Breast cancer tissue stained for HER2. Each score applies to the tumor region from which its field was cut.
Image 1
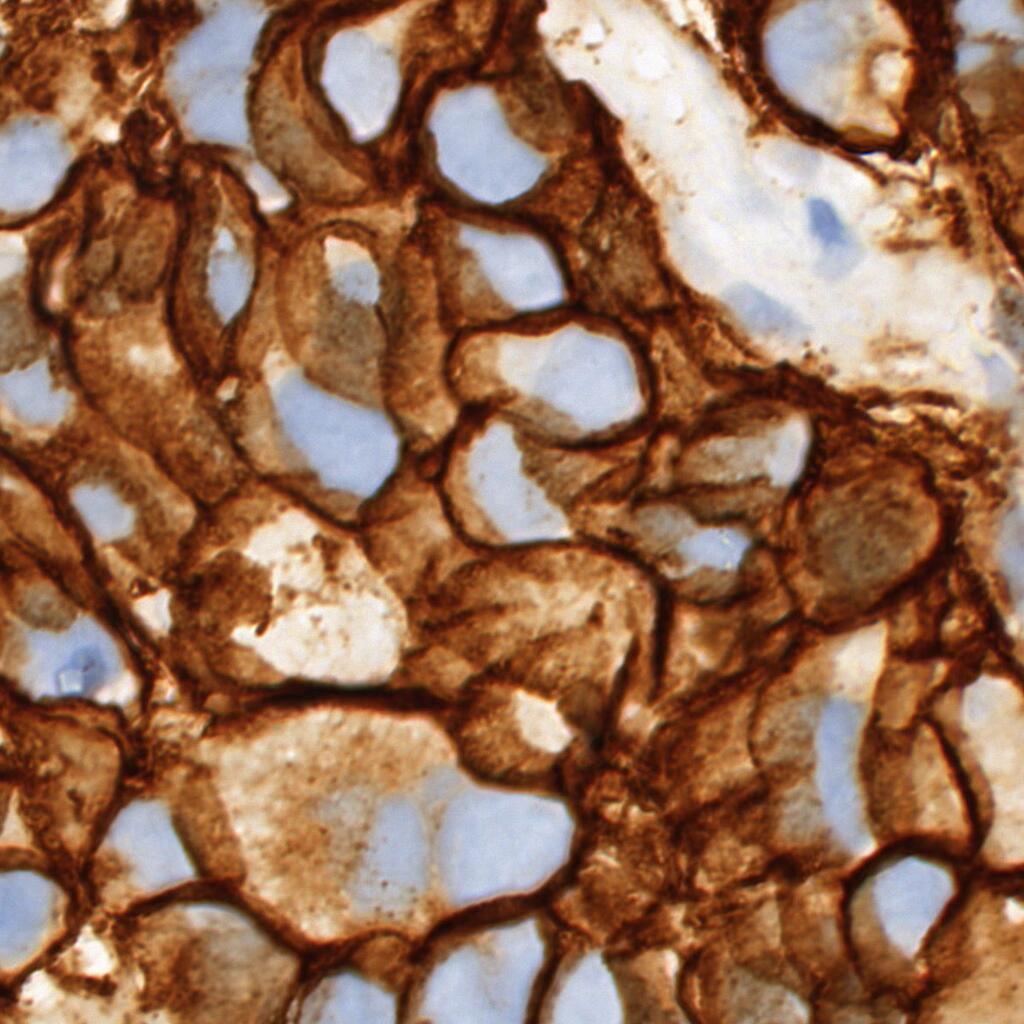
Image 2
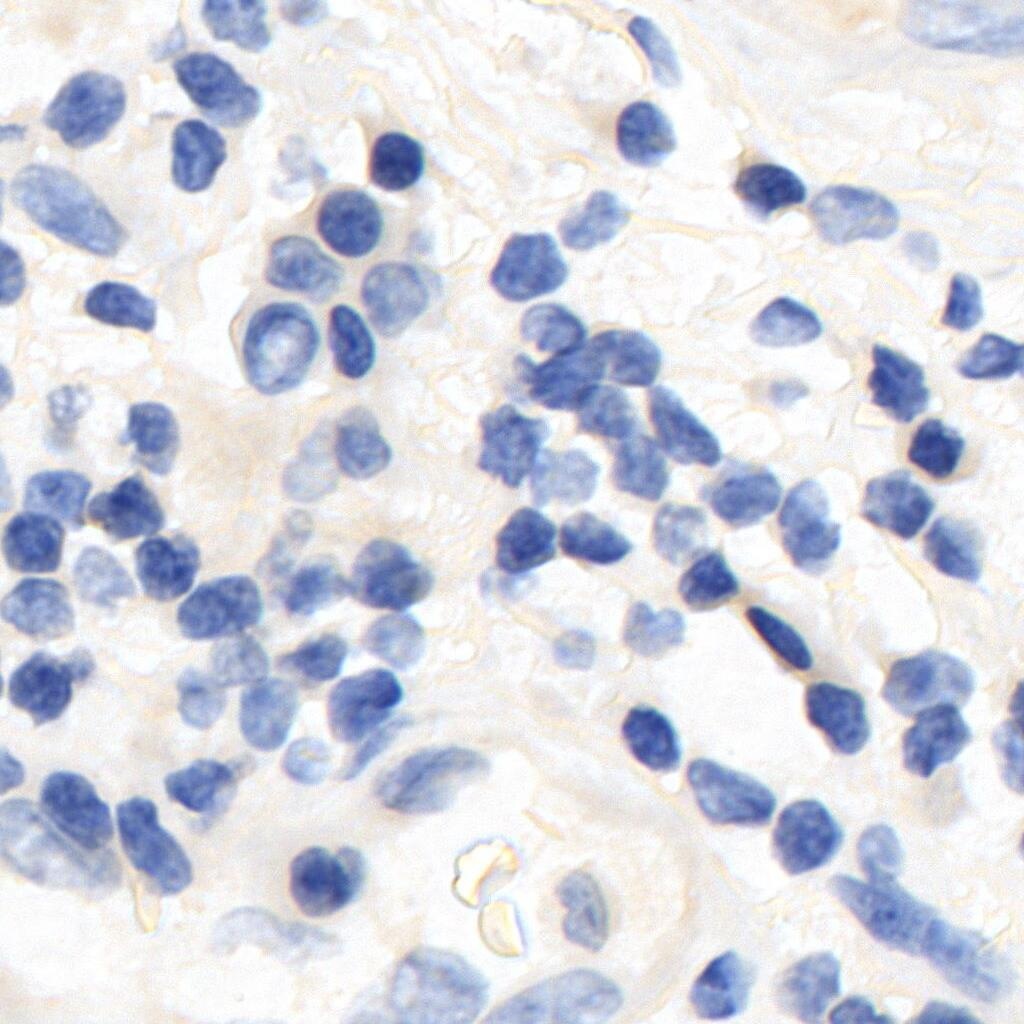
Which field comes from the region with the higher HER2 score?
The region of Image 1 (3+) scores higher than the region of Image 2 (0).
Image 1: positive.
Image 2: negative.